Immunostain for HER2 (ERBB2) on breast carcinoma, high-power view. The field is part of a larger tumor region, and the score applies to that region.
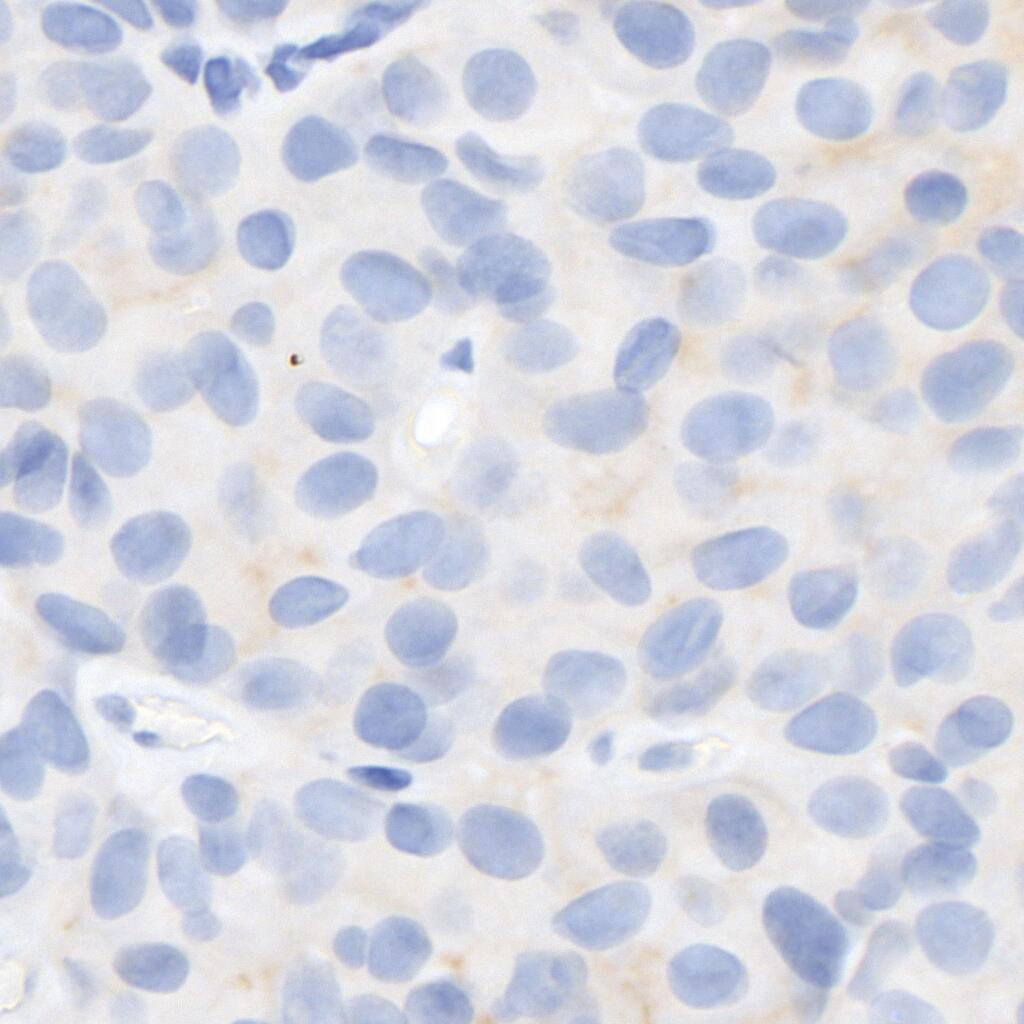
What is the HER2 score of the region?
The region is negative for HER2 by immunohistochemistry (score 0).